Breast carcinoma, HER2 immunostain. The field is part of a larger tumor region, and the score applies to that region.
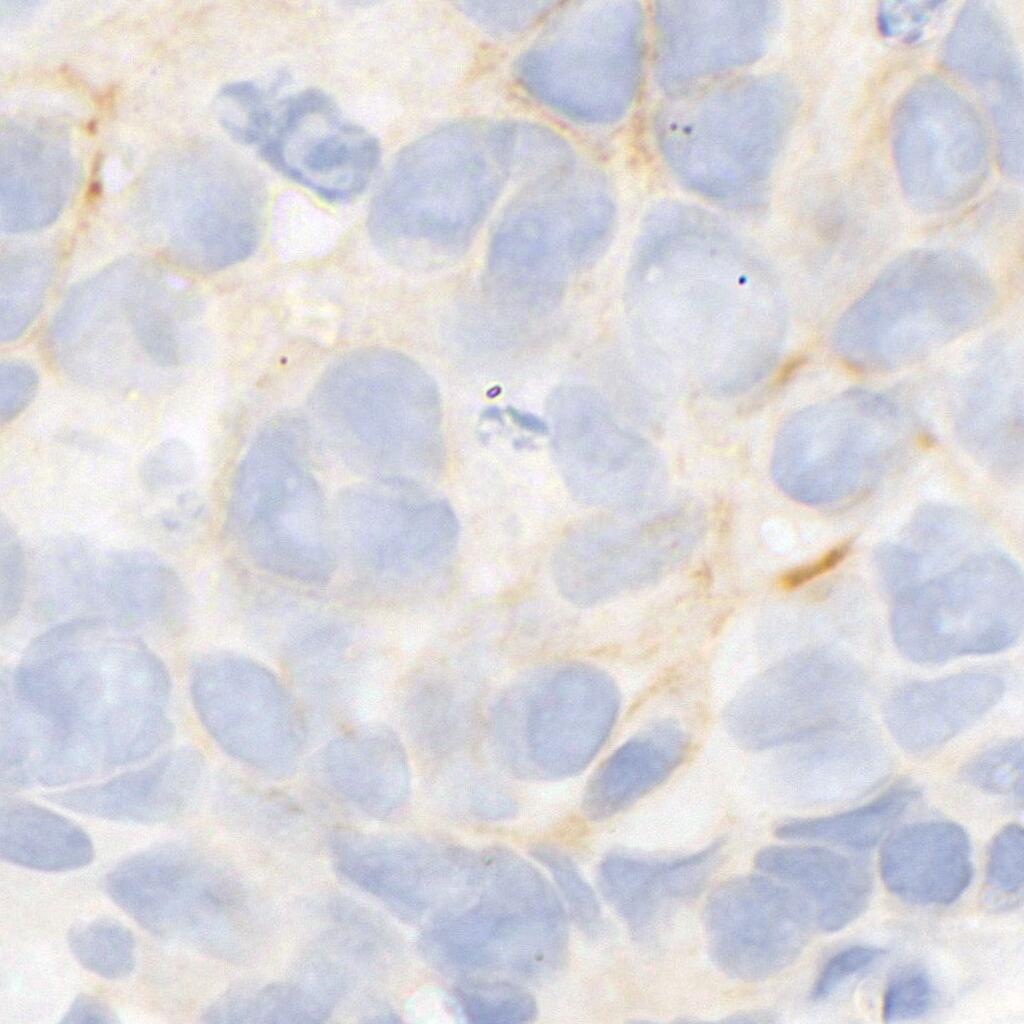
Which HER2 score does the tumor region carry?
HER2 score of the region: 0, negative.